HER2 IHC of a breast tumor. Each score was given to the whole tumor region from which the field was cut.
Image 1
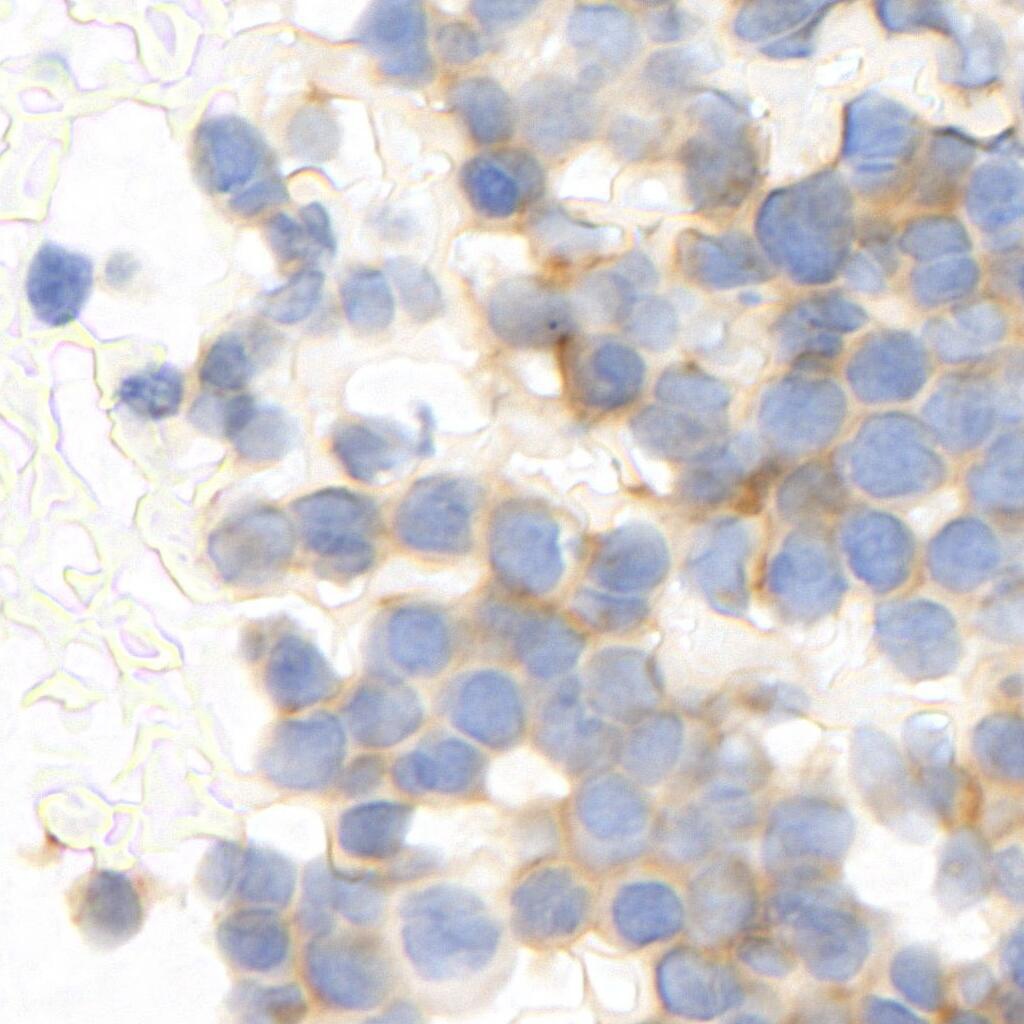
{"region_her2_score": "1+", "interpretation": "negative"}
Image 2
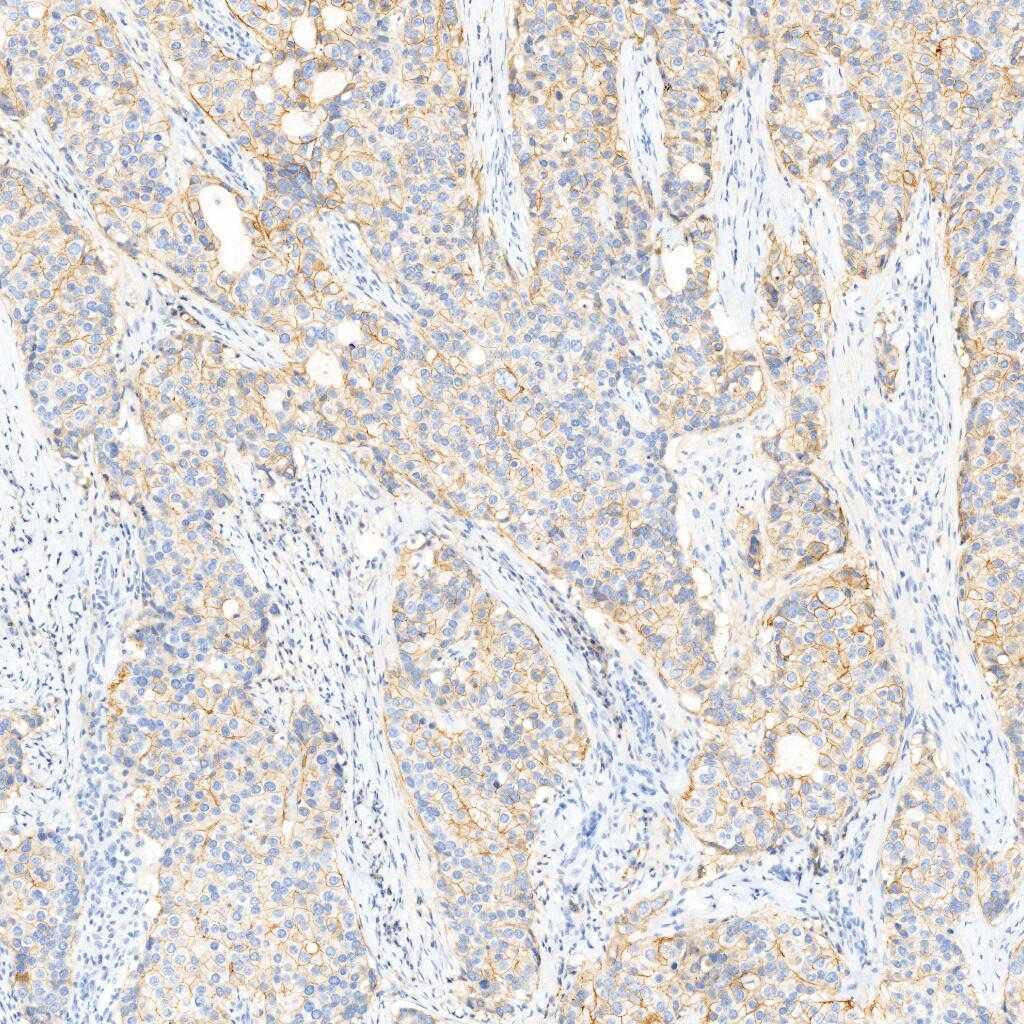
{"region_her2_score": "2+", "interpretation": "equivocal"}
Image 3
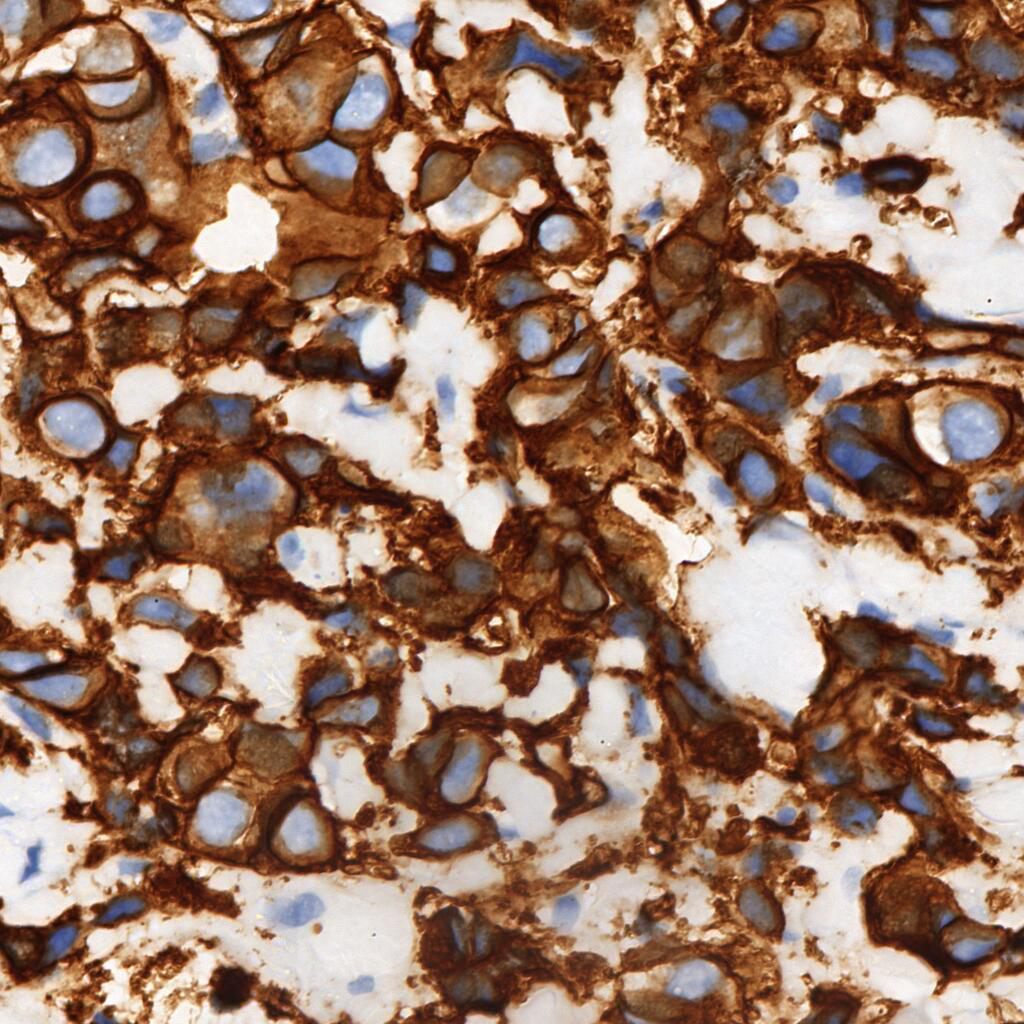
{"region_her2_score": "3+", "interpretation": "positive"}
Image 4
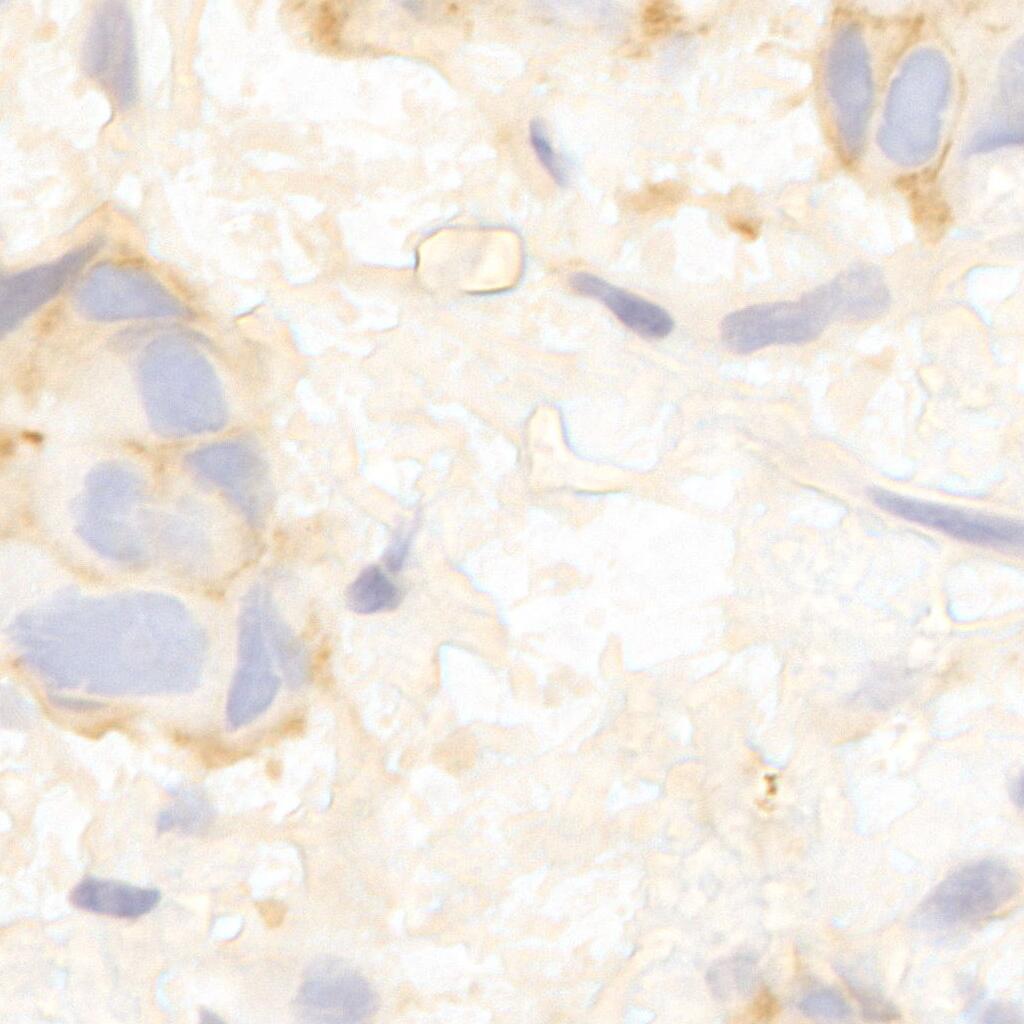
{"region_her2_score": "1+", "interpretation": "negative"}